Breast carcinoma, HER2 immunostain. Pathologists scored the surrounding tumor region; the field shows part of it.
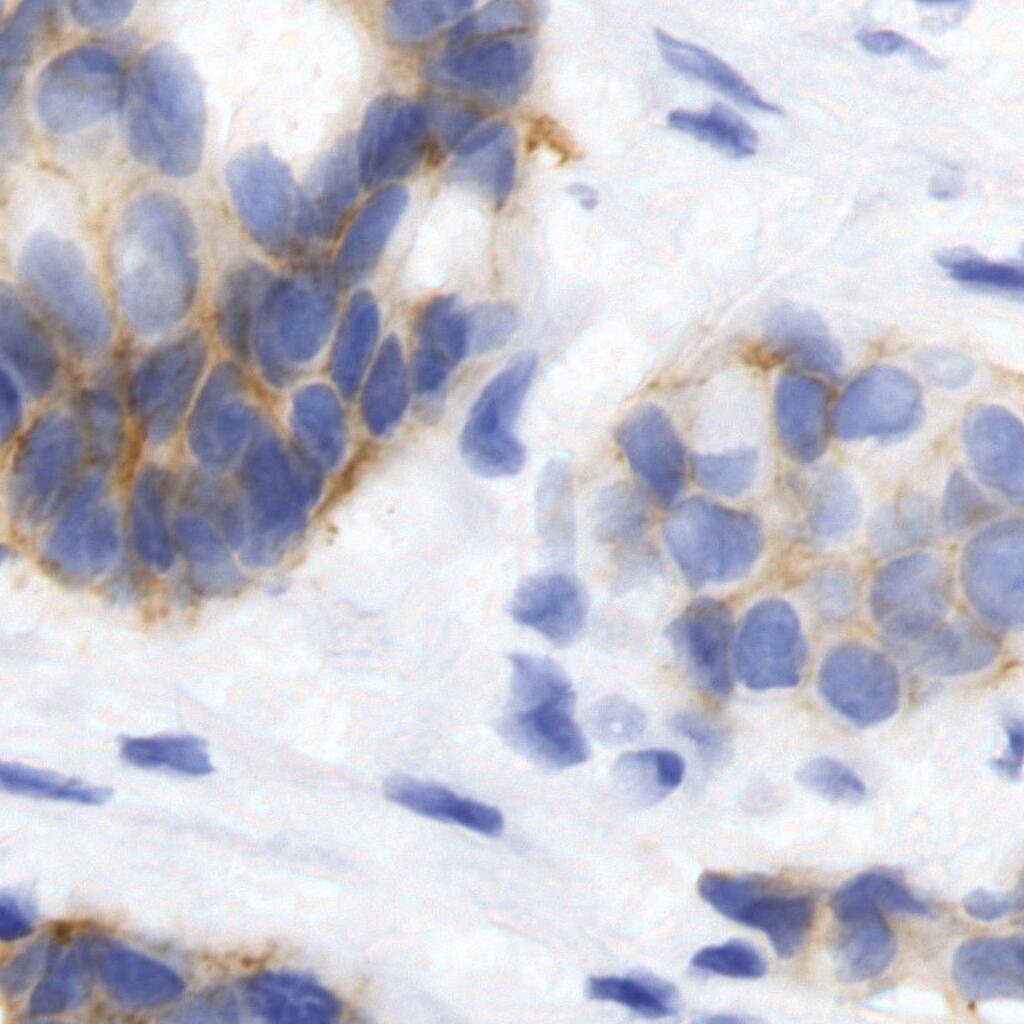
HER2 score of the region: 1+, negative.